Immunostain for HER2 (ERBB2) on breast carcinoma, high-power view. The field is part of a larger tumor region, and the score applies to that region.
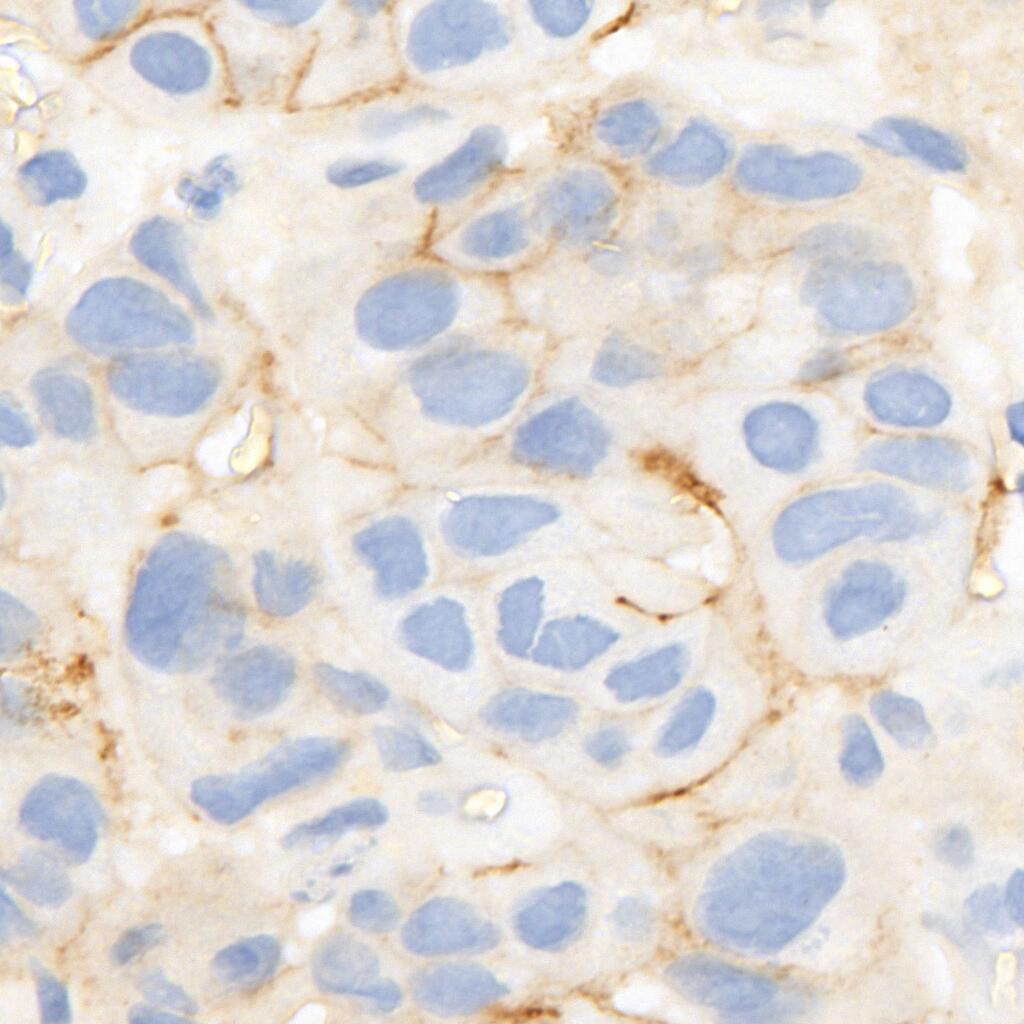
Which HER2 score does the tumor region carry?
HER2 score of the region: 1+, negative.